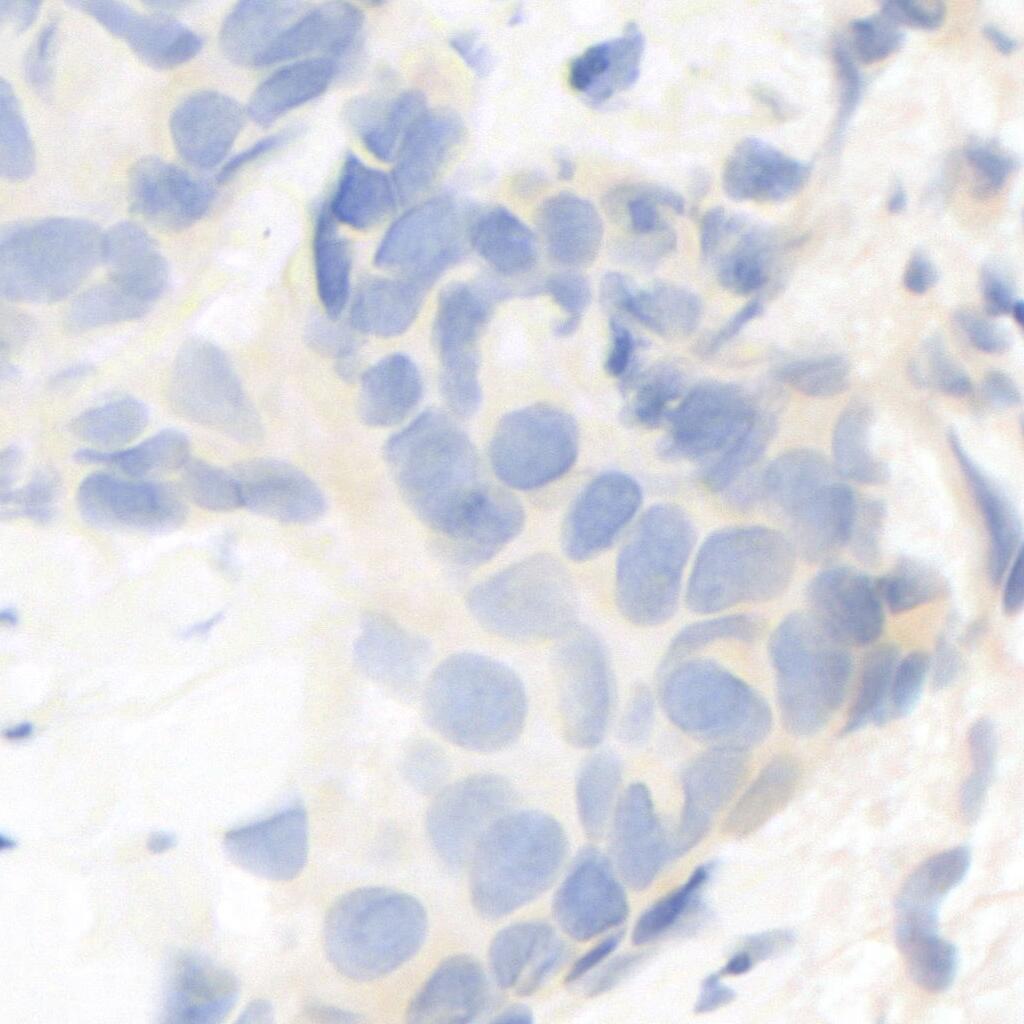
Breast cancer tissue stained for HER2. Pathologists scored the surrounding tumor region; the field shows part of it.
HER2 score of the region: 0 (negative).